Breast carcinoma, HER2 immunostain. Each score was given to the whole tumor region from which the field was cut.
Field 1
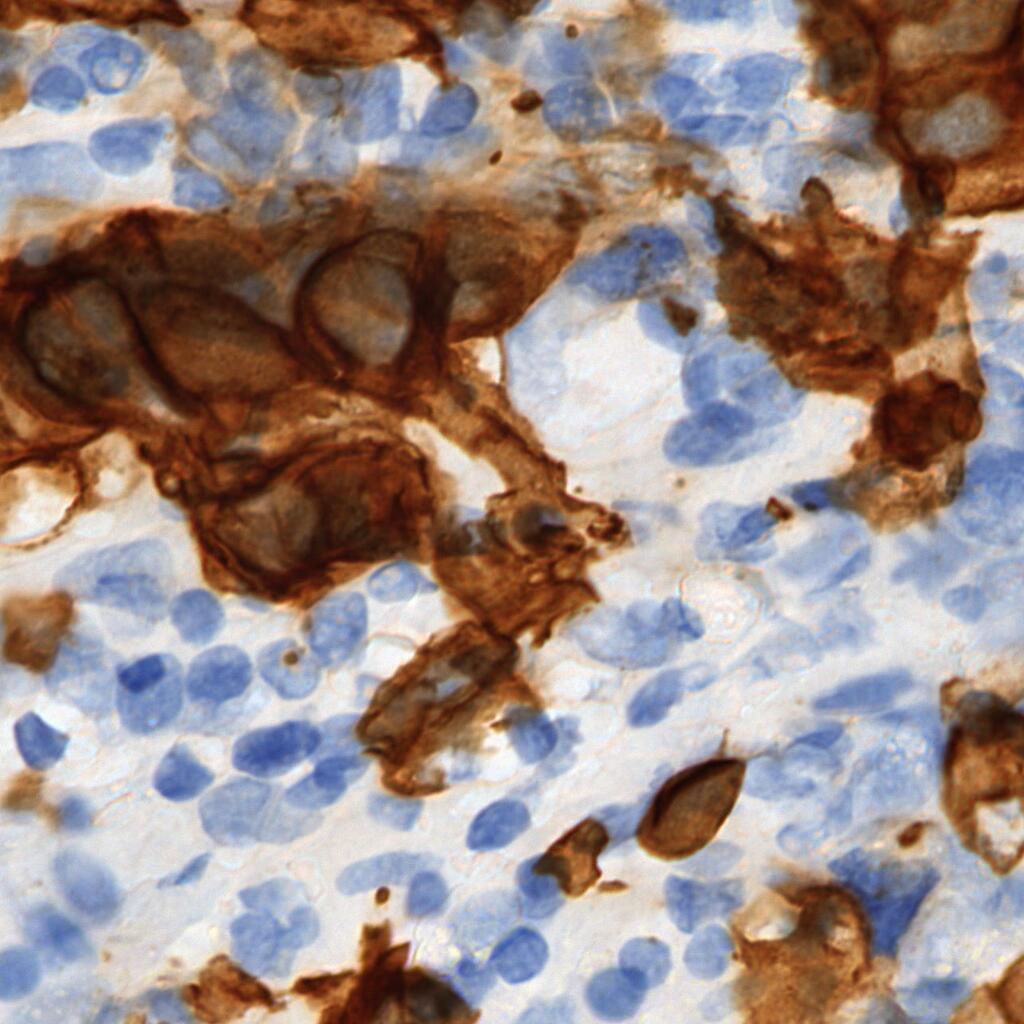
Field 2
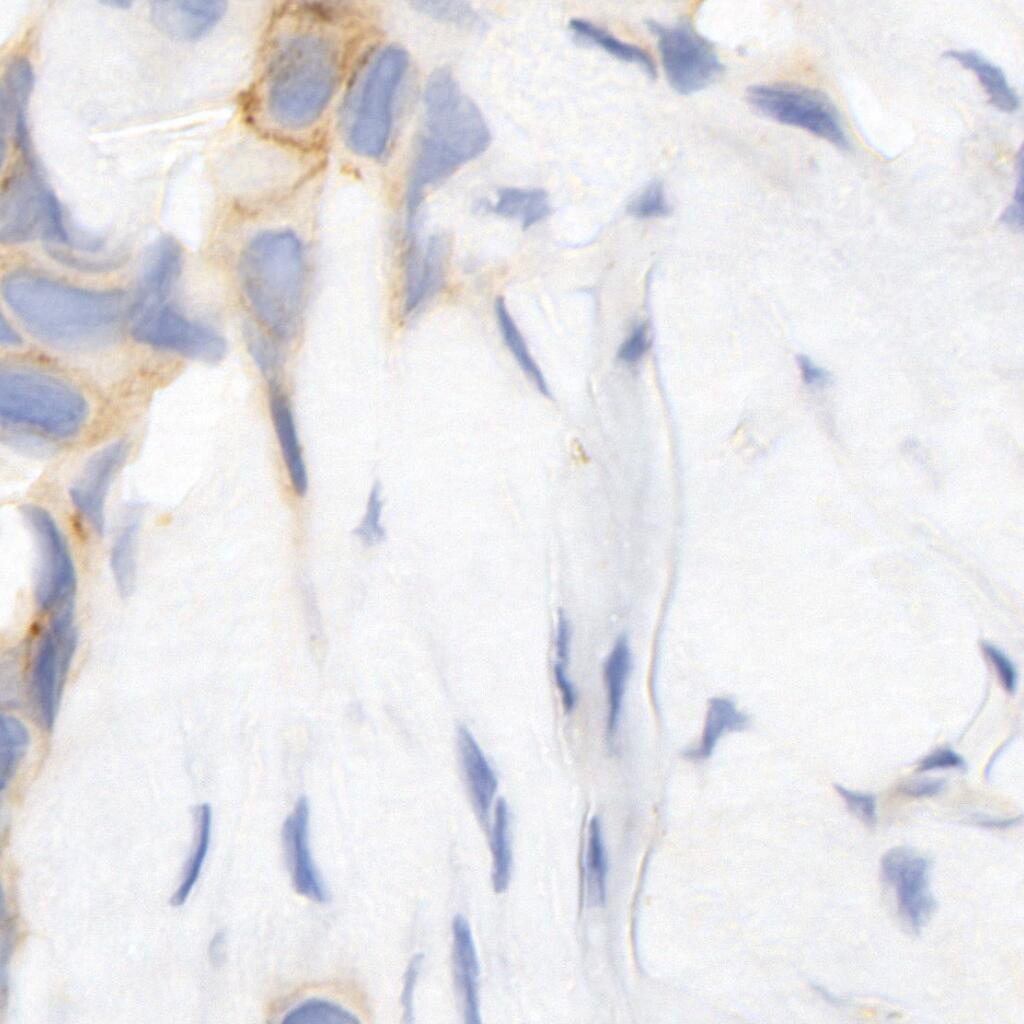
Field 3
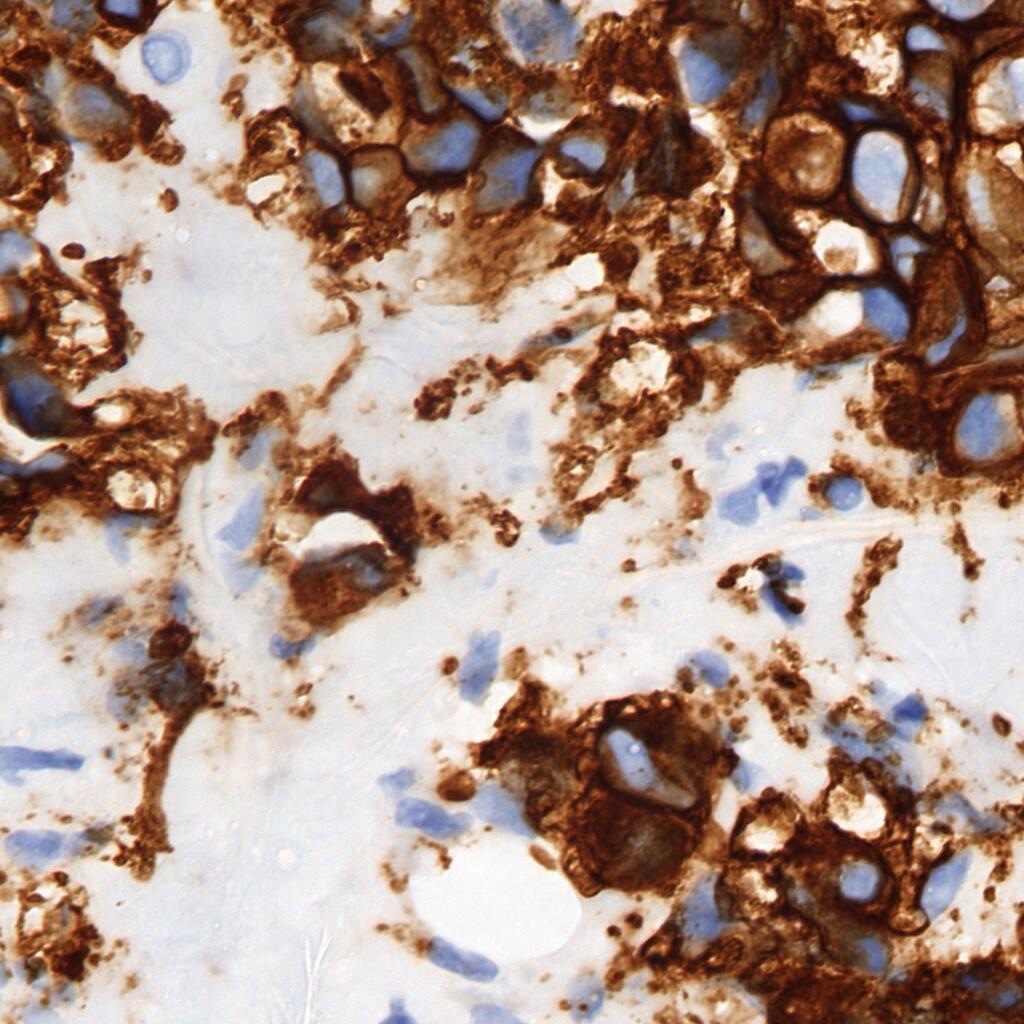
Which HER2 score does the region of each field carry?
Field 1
The region scores 3+, which is positive.
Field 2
The region scores 1+, which is negative.
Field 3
Region's HER2 IHC score: 3+, positive. This score means intense, complete circumferential membrane staining in over 10% of tumor cells.